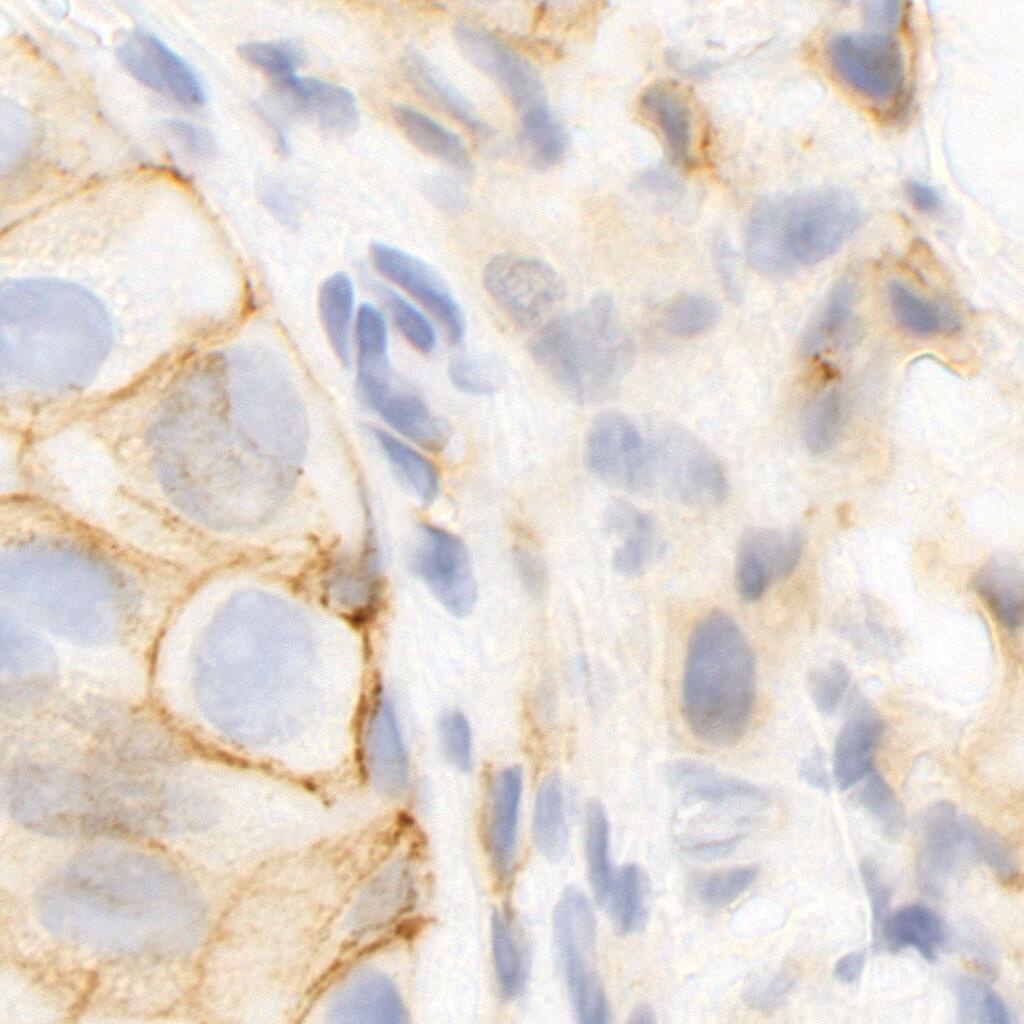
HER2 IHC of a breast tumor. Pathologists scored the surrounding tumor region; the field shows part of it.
The region is negative for HER2 by immunohistochemistry (score 1+). One field does not decide a patient's score, which is read over all tumor cells in the specimen.